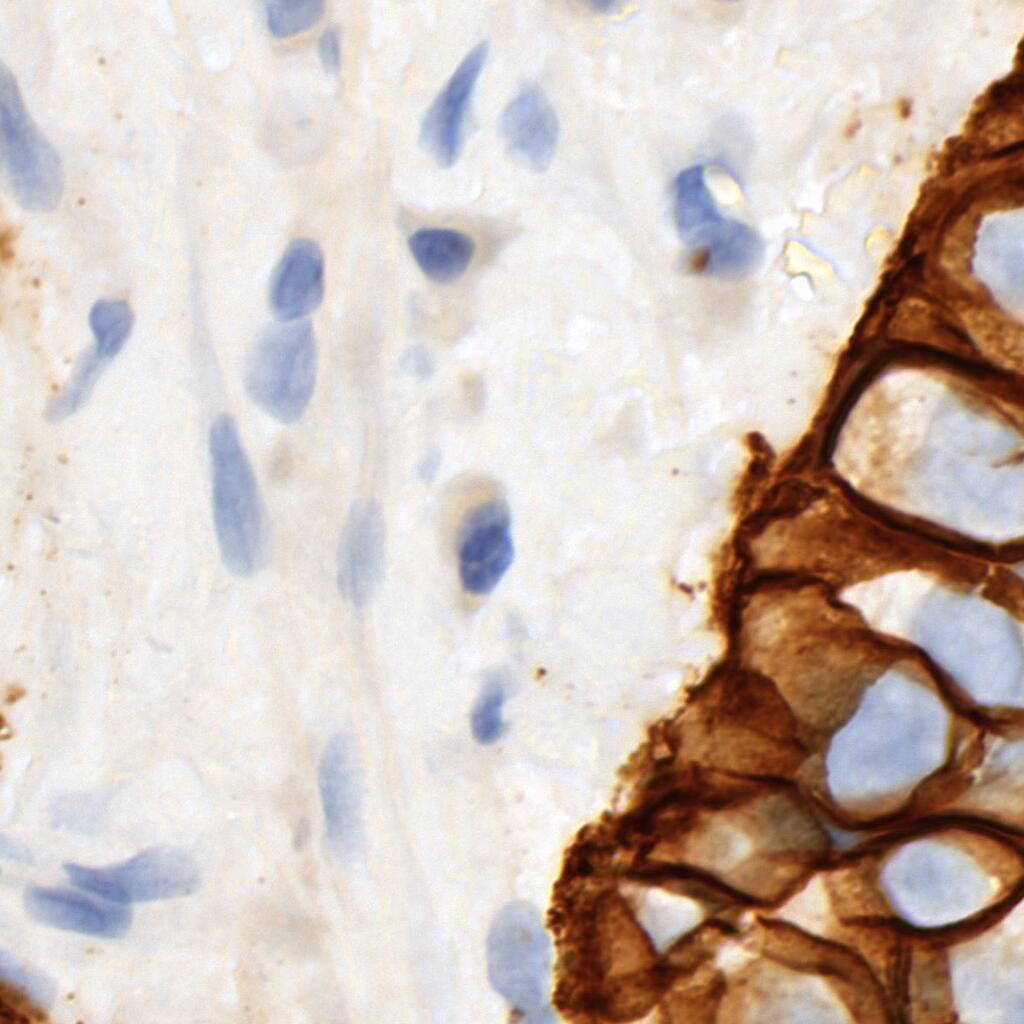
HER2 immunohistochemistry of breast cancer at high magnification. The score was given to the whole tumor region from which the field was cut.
HER2 score of the region: 3+
Interpretation: positive